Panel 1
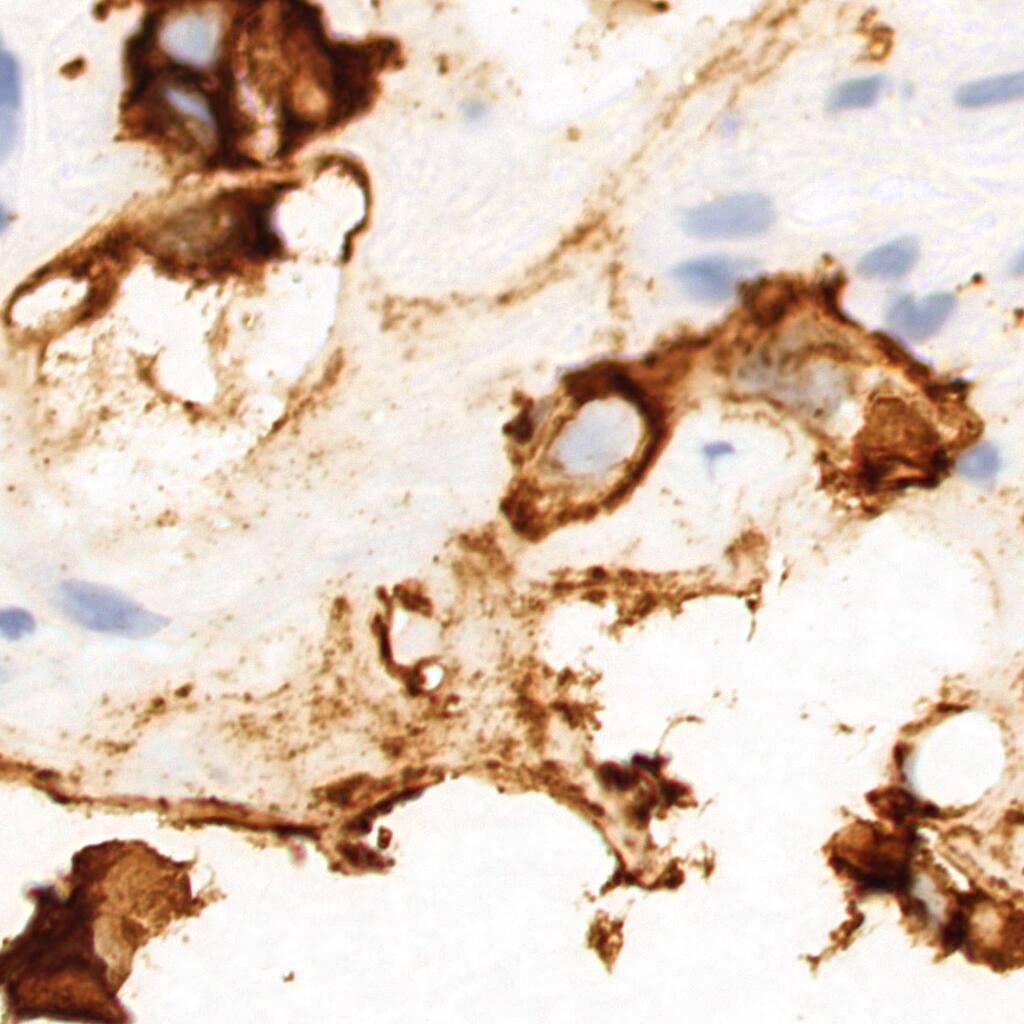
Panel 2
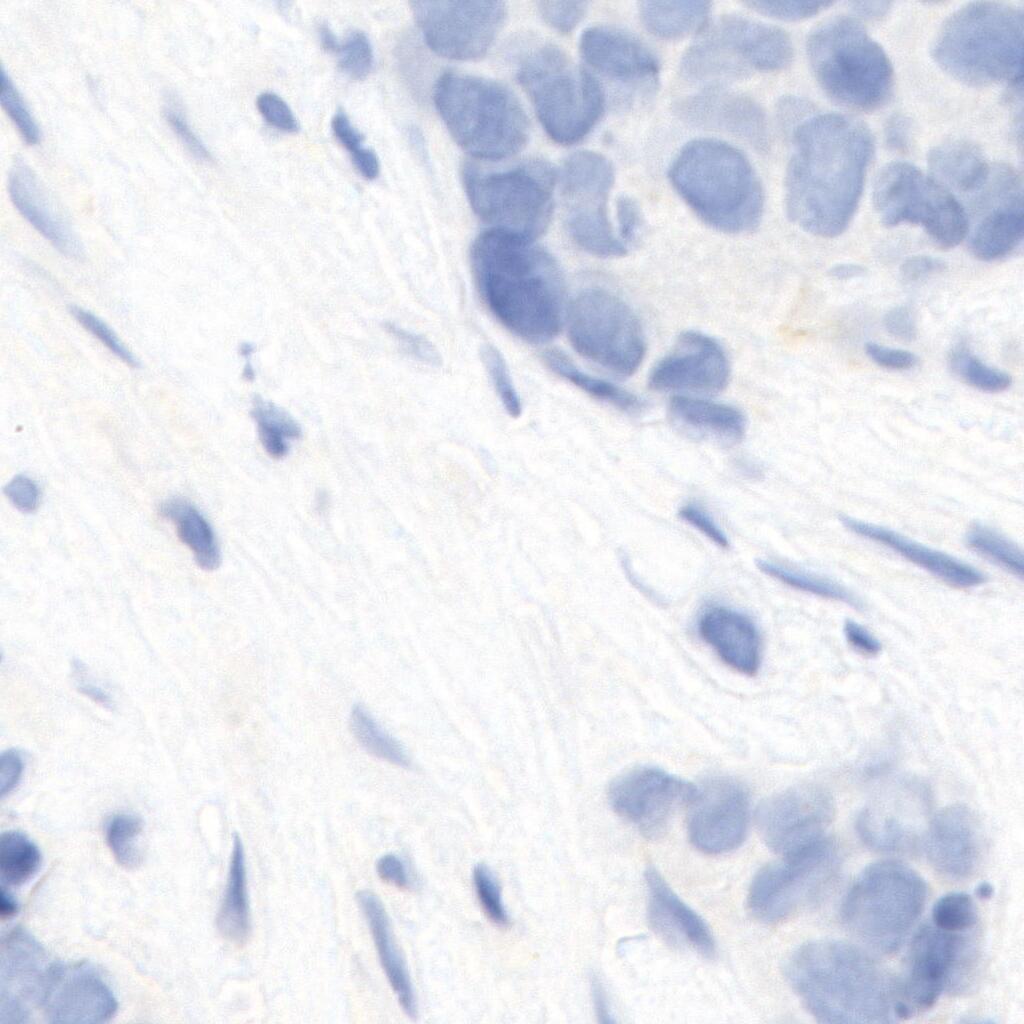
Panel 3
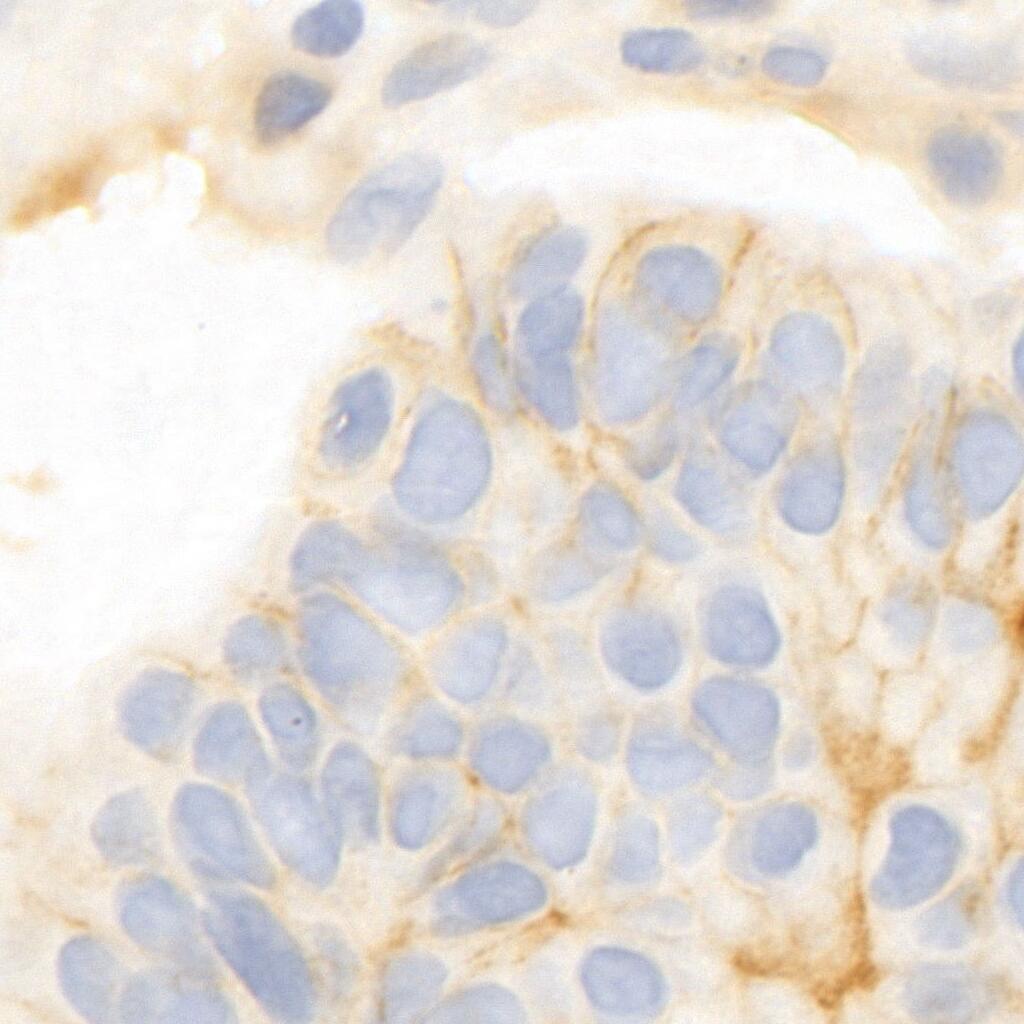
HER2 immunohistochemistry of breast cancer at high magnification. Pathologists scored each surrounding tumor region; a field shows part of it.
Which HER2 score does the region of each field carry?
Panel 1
The region scores 3+, which is positive.
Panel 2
The region scores 0, which is negative.
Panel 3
The region is negative for HER2 by immunohistochemistry (score 1+).